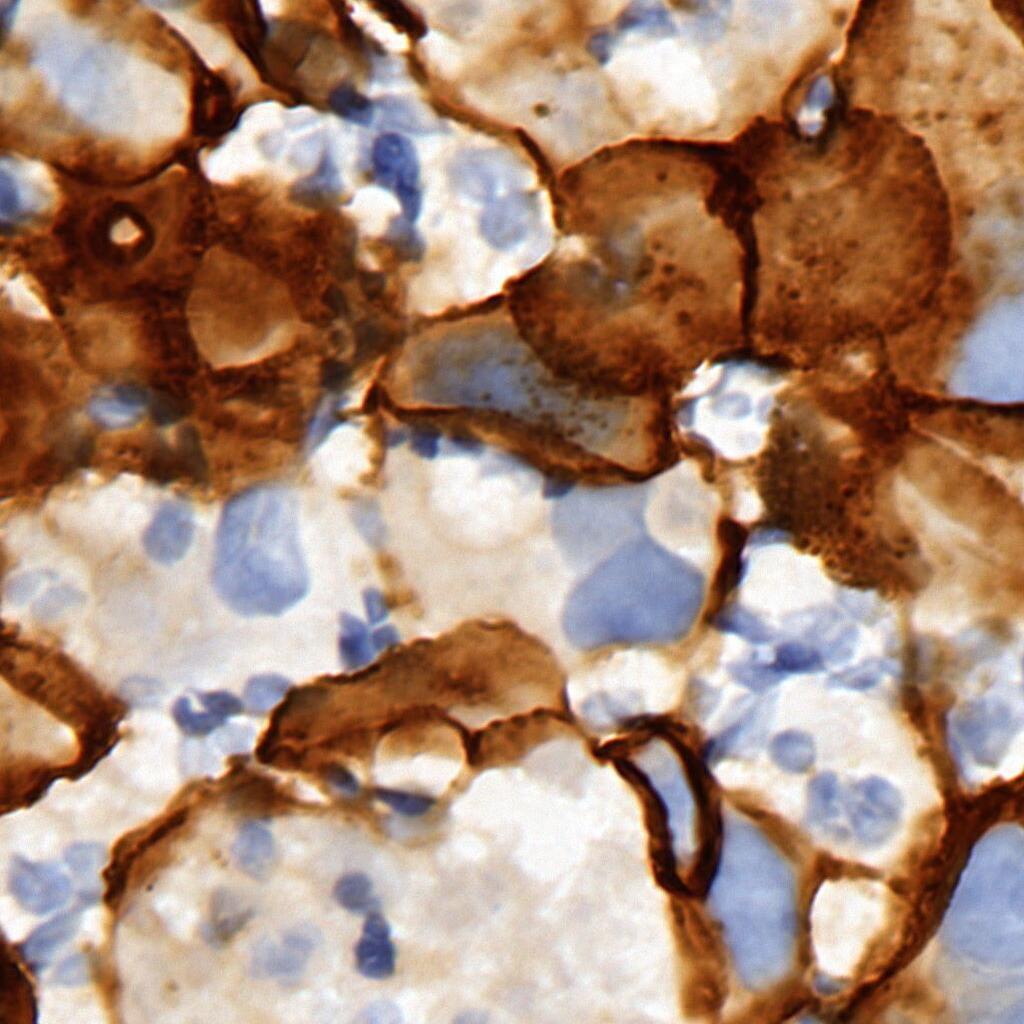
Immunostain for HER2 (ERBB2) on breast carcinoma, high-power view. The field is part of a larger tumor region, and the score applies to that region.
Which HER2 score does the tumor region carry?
The region scores 3+, a score defined as strong, complete circumferential membrane staining in more than 10% of tumor cells. The result is positive.